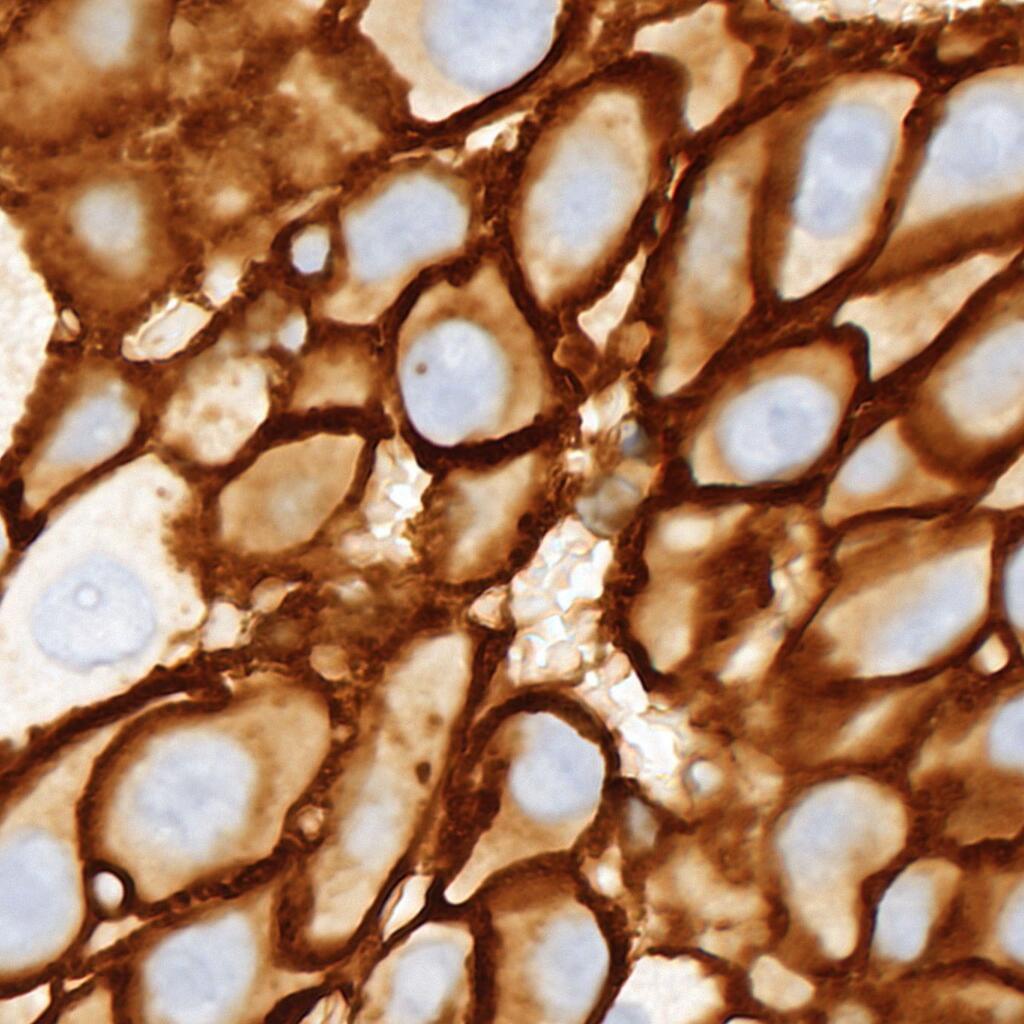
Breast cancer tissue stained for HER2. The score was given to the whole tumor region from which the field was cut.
{"region_her2_ihc_score": "3+", "interpretation": "positive"}